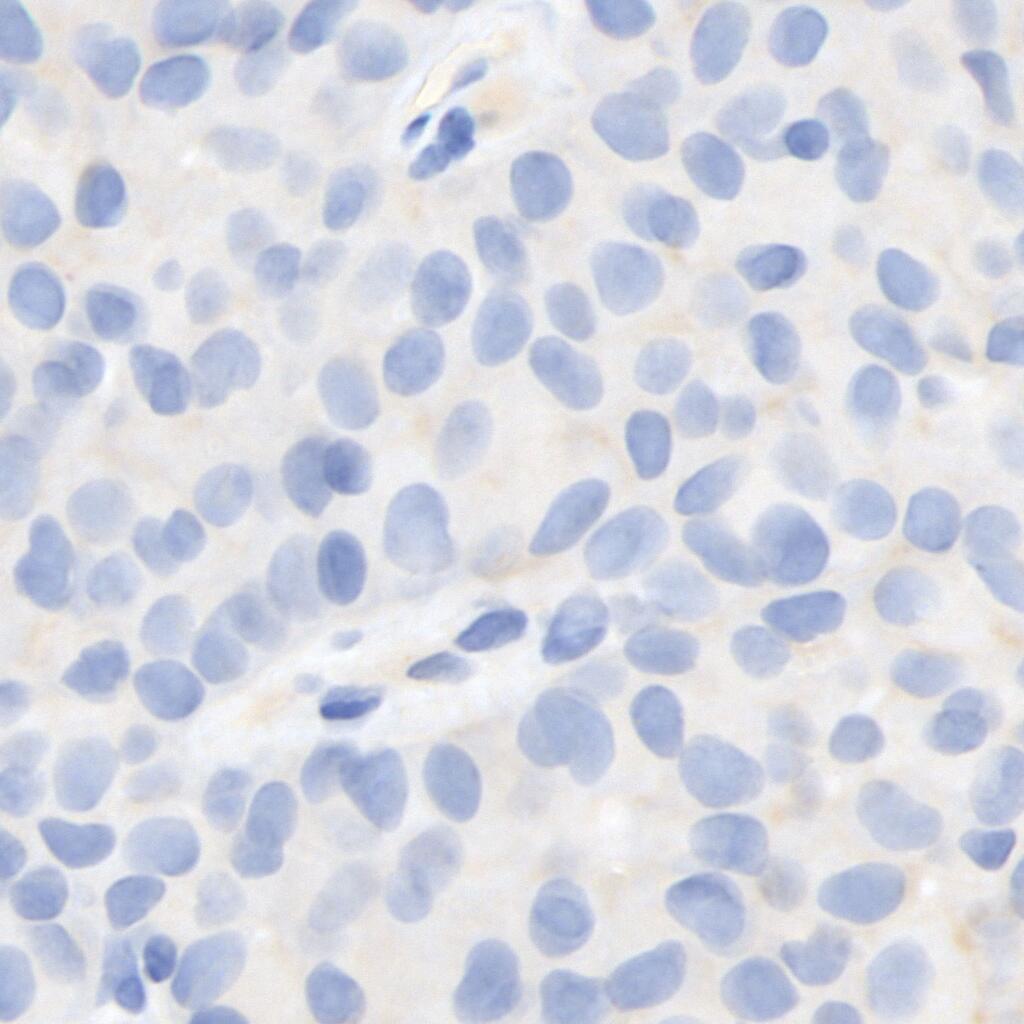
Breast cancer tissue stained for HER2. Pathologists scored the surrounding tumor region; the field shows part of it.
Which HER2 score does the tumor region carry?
HER2 score of the region: 0 (negative). A patient's HER2 score is read over the whole tumor, not one field.